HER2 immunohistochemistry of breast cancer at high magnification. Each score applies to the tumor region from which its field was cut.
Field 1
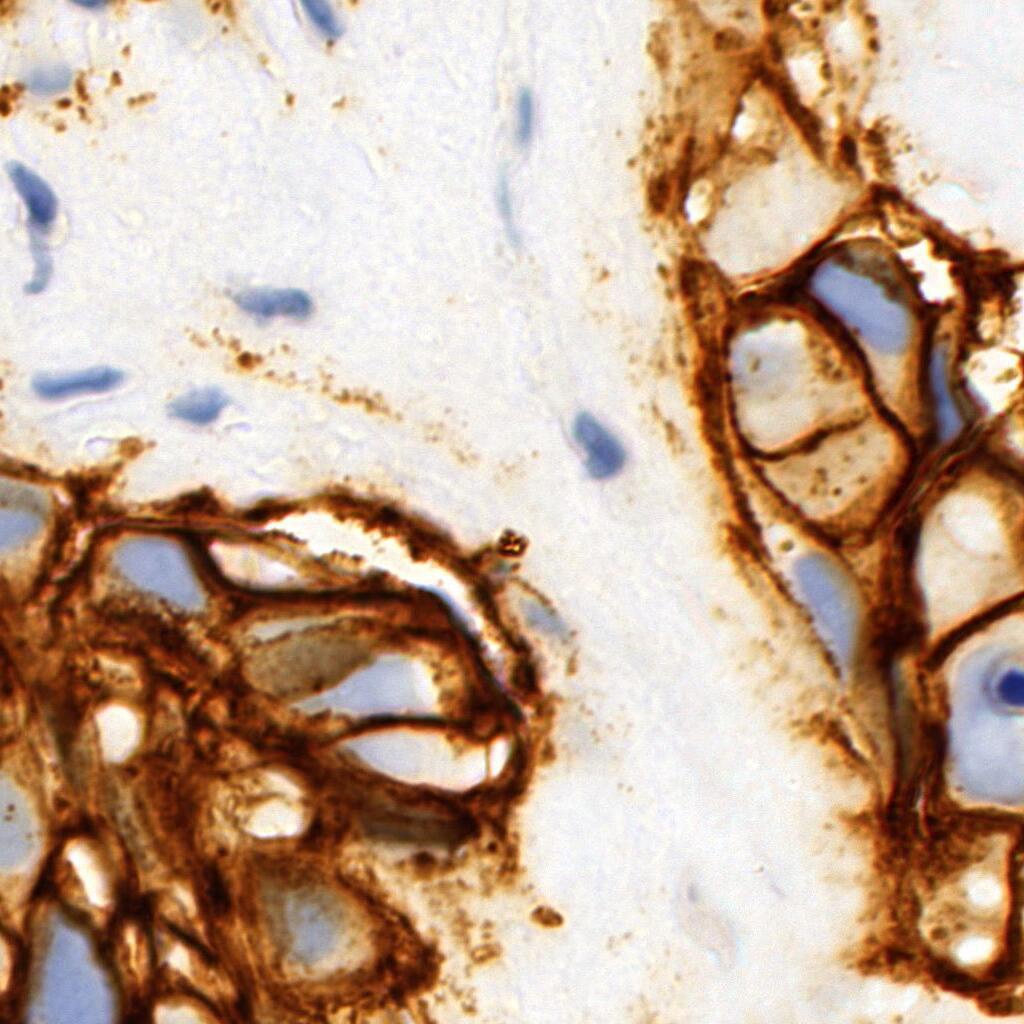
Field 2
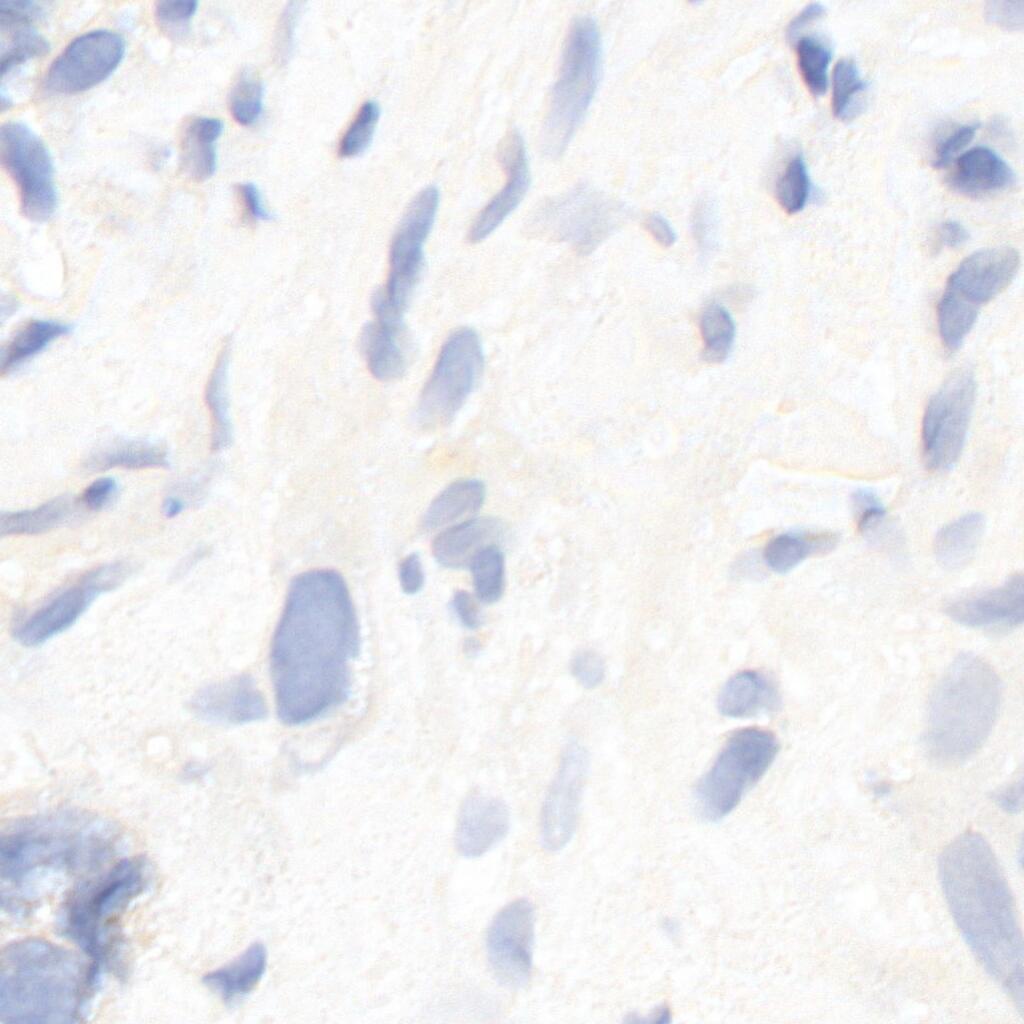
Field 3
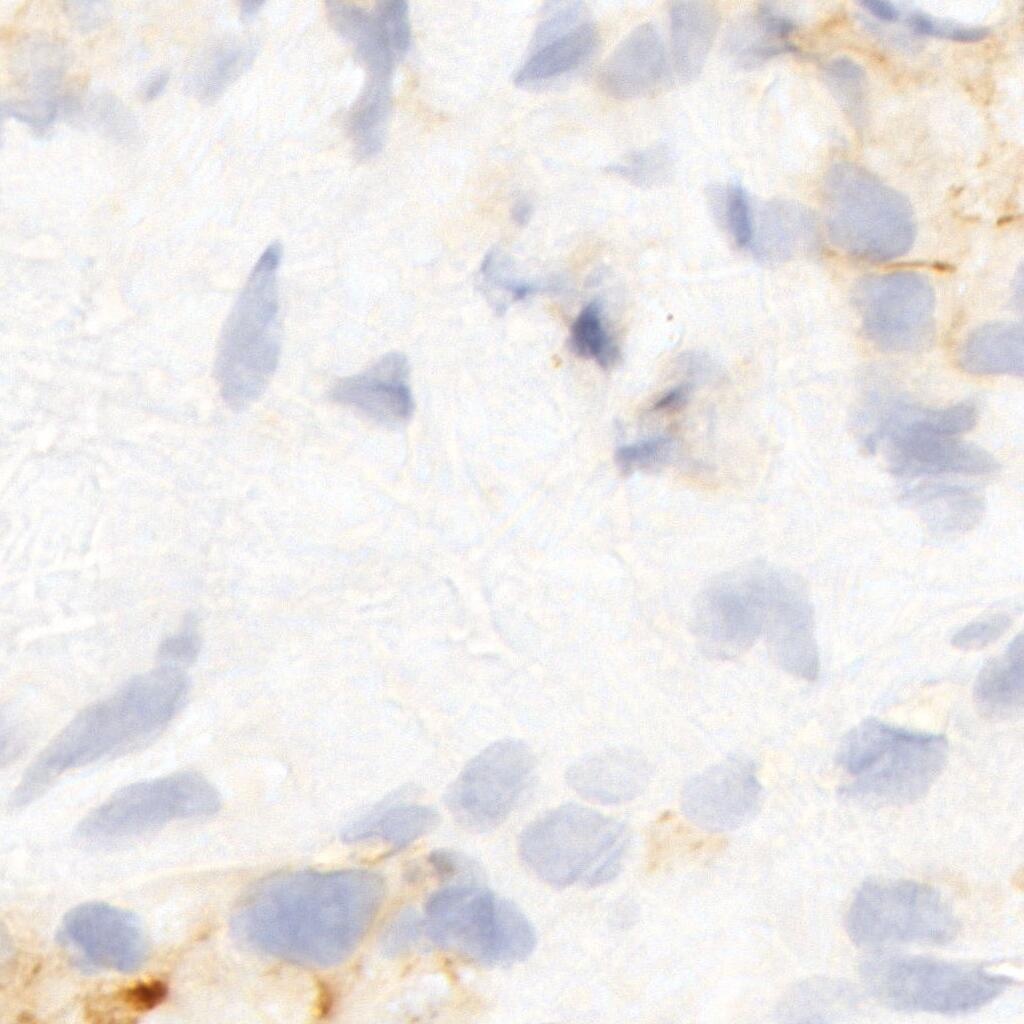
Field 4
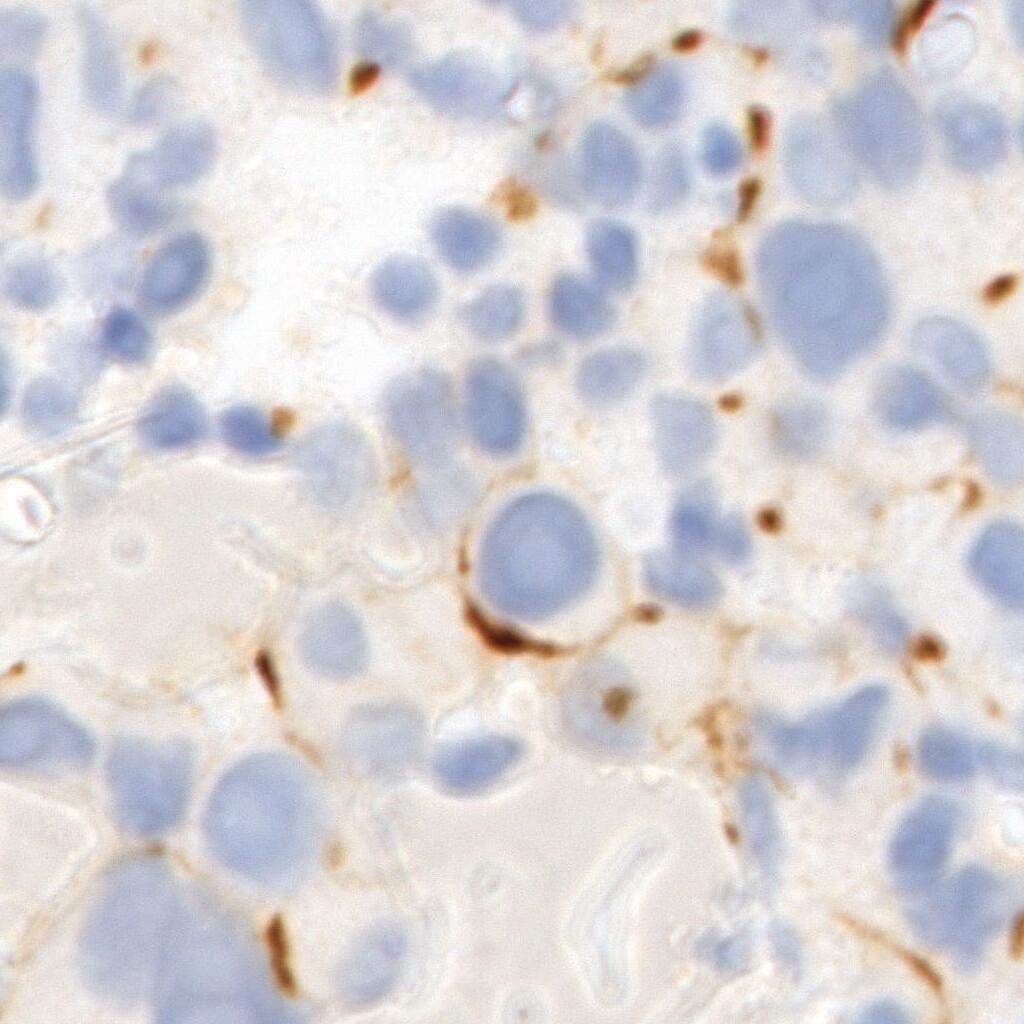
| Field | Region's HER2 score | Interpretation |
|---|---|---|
| 1 | 3+ | positive |
| 2 | 0 | negative |
| 3 | 1+ | negative |
| 4 | 1+ | negative |